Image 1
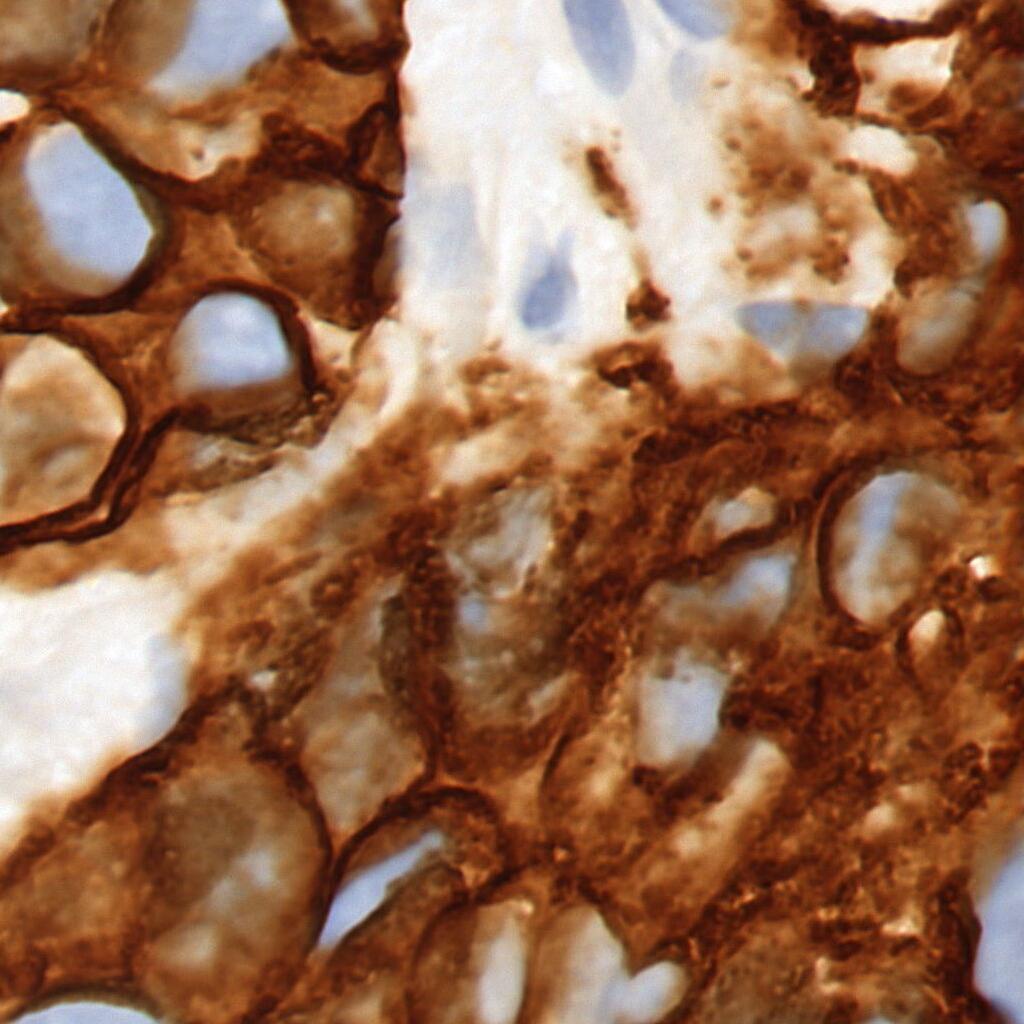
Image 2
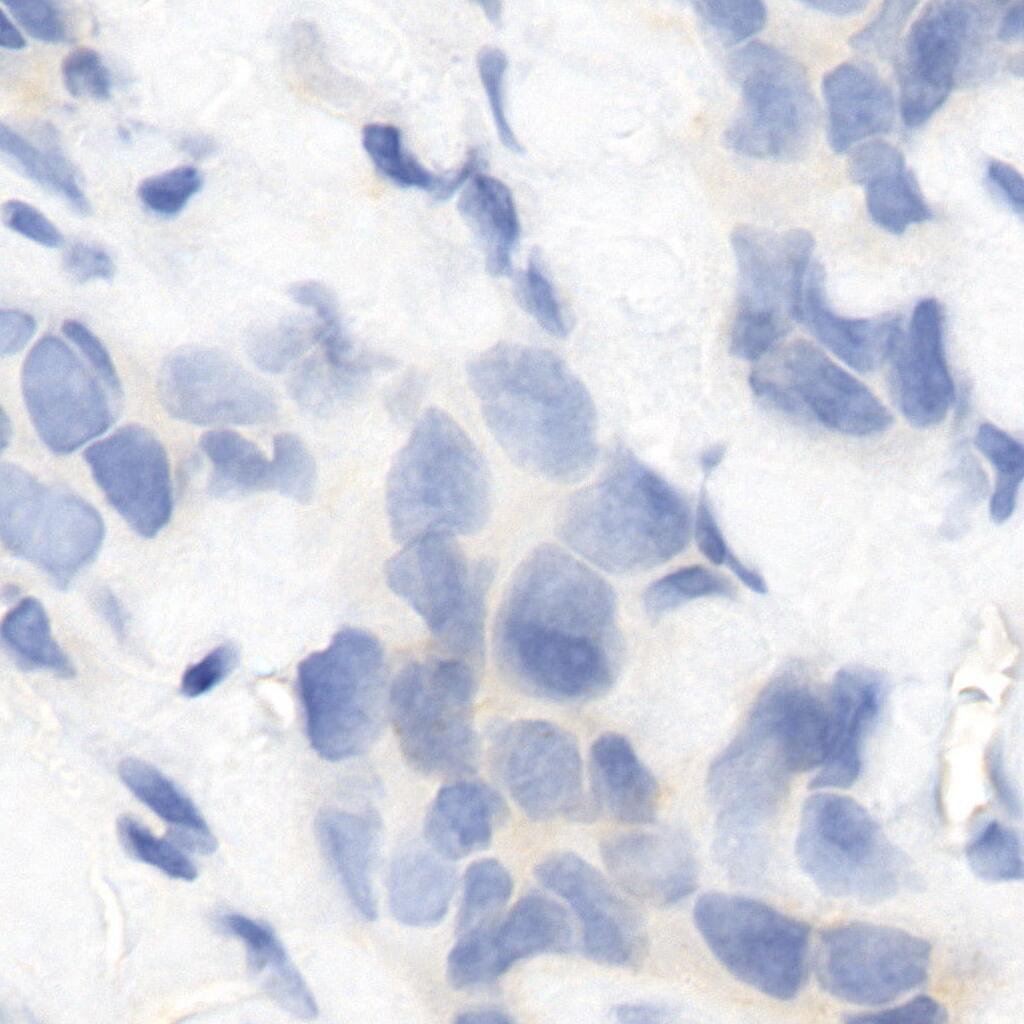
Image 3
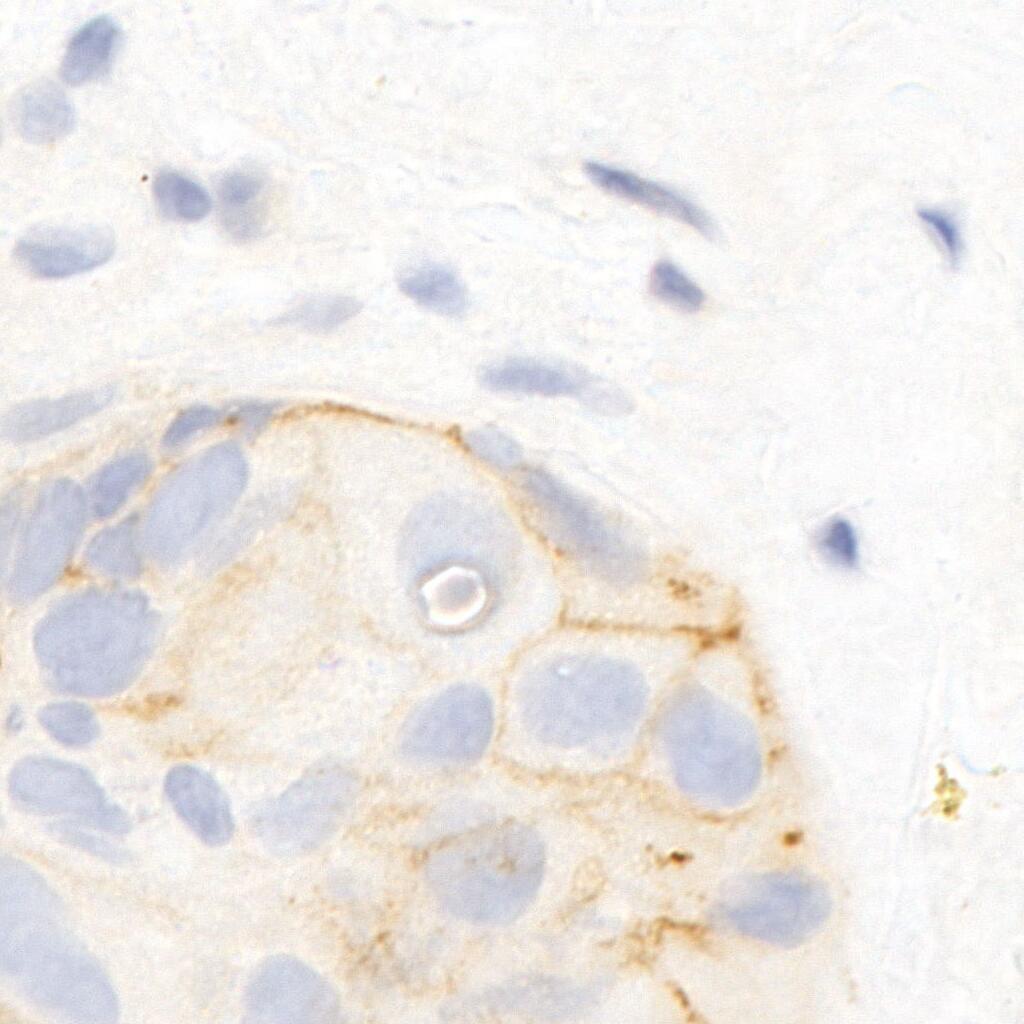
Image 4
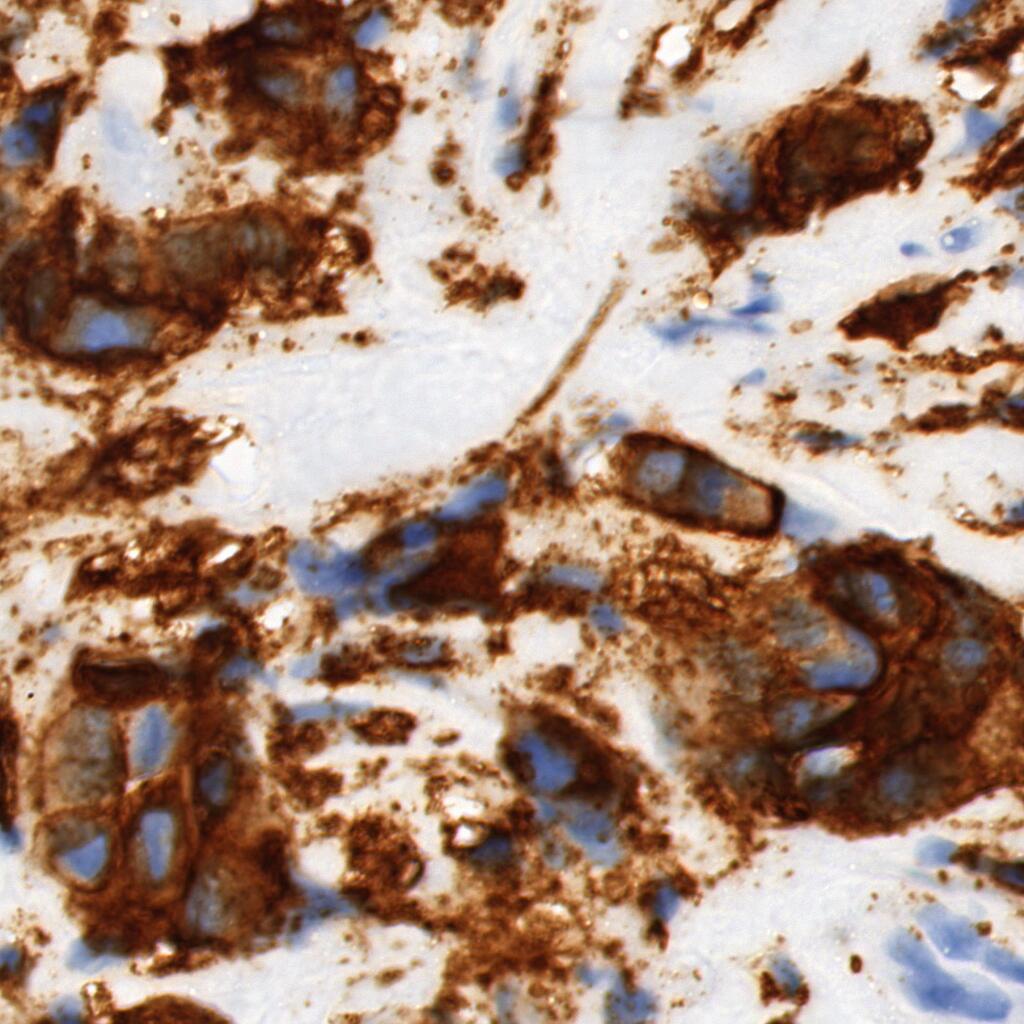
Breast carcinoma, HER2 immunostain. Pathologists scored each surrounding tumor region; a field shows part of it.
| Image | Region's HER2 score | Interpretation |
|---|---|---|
| 1 | 3+ | positive |
| 2 | 0 | negative |
| 3 | 1+ | negative |
| 4 | 3+ | positive |